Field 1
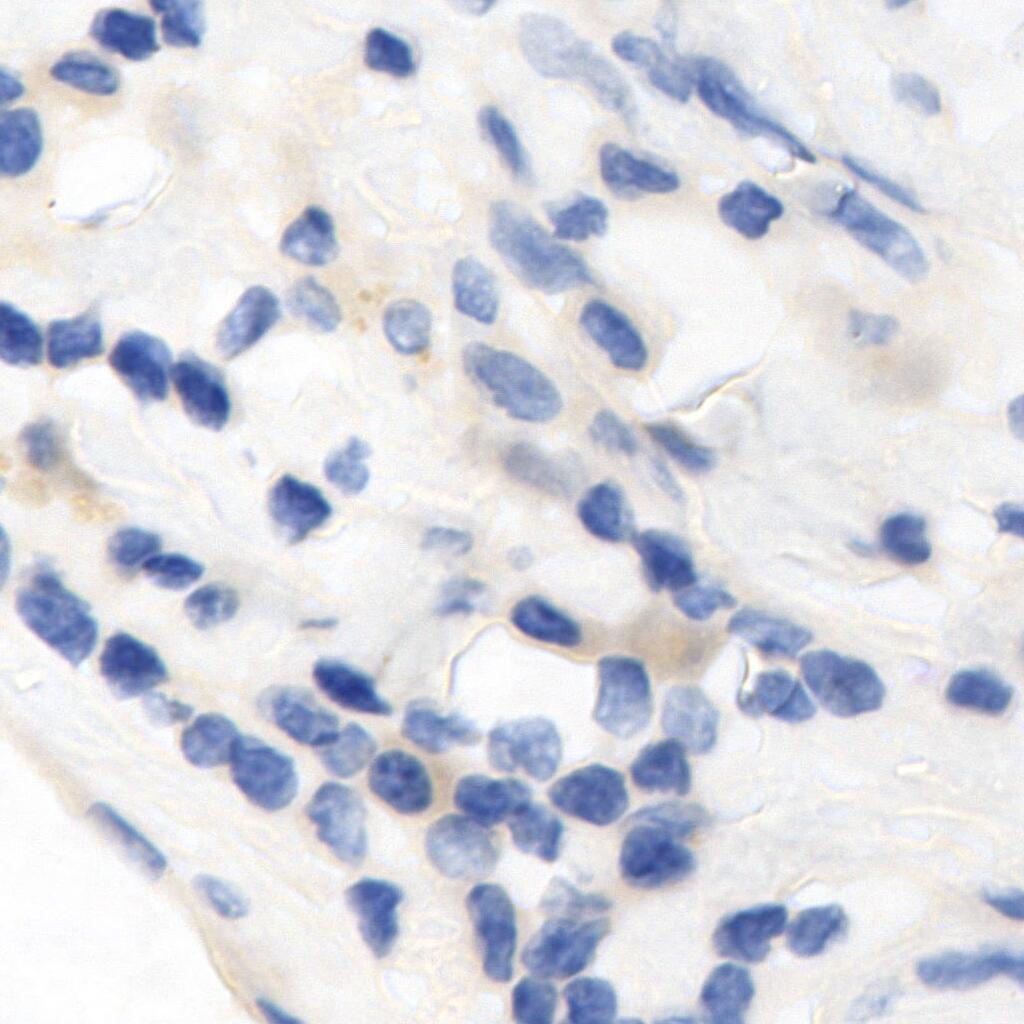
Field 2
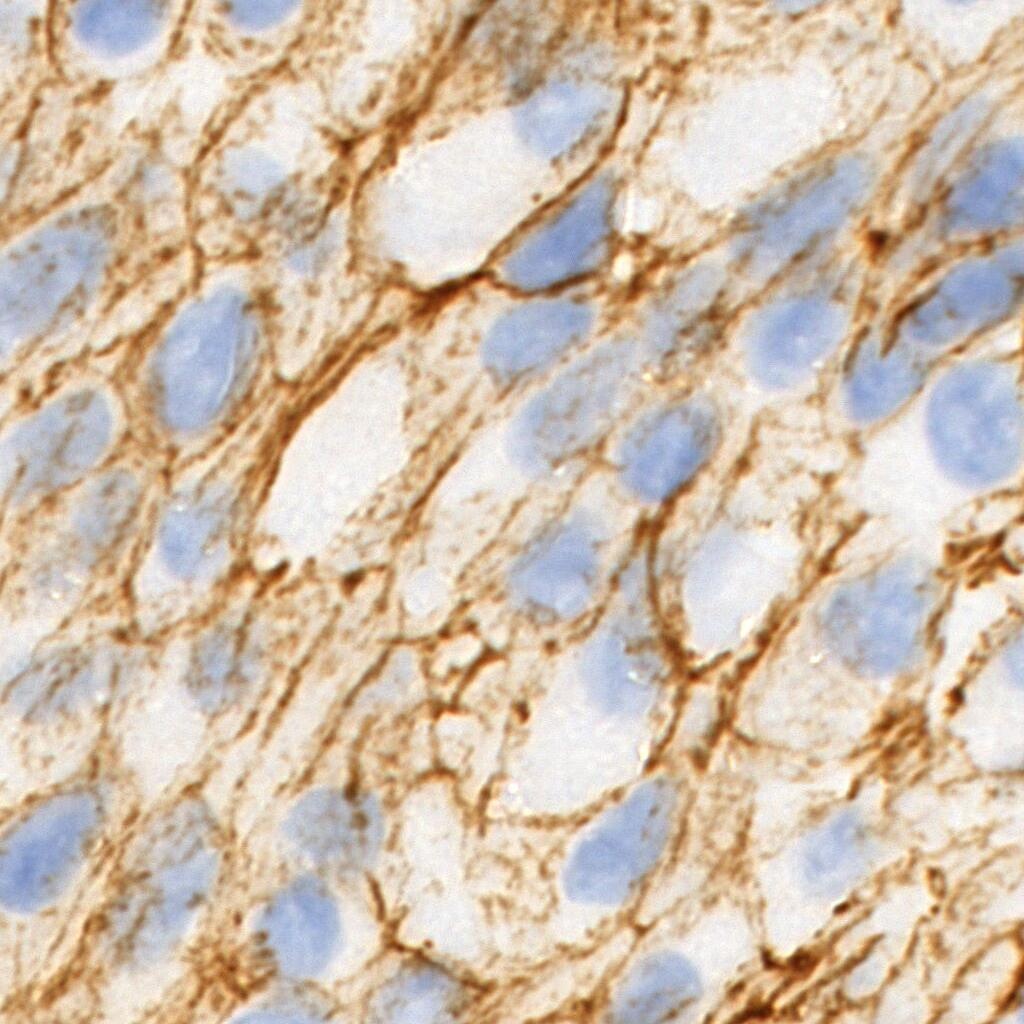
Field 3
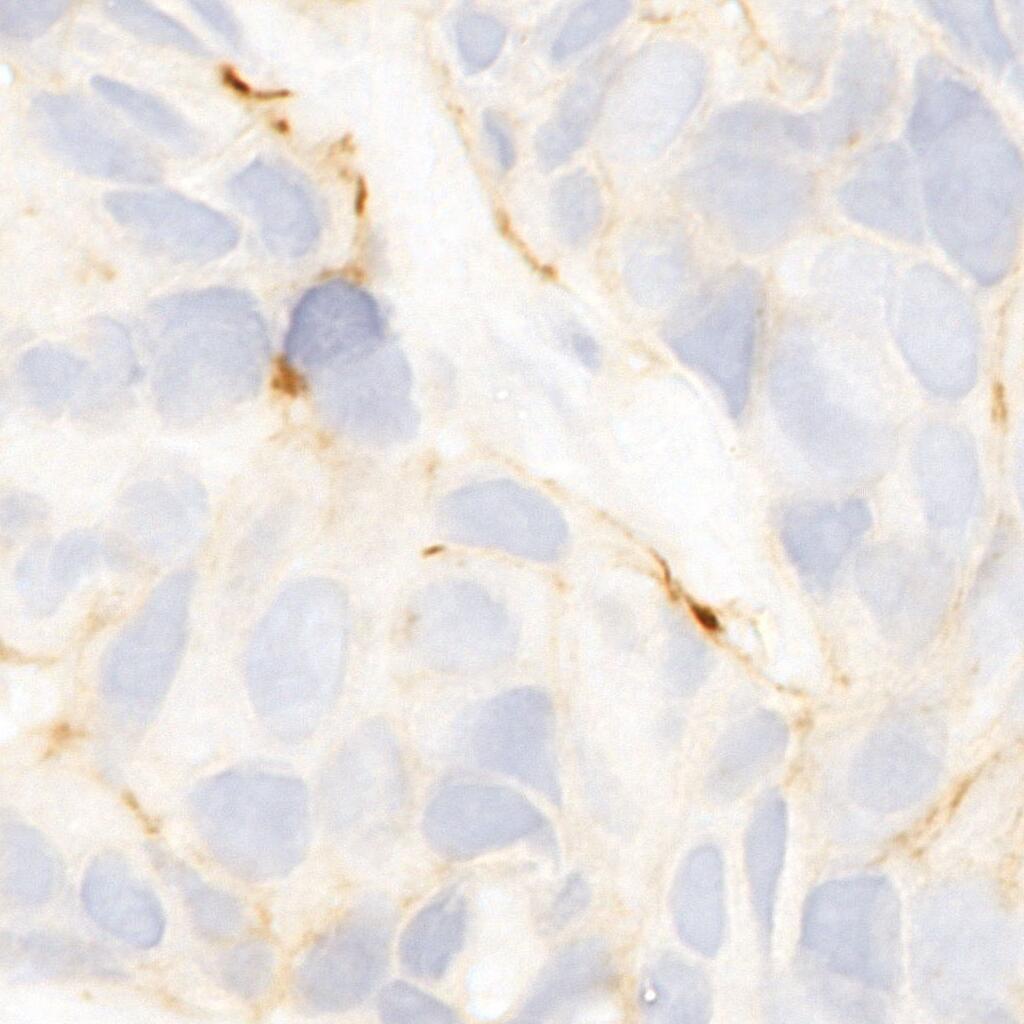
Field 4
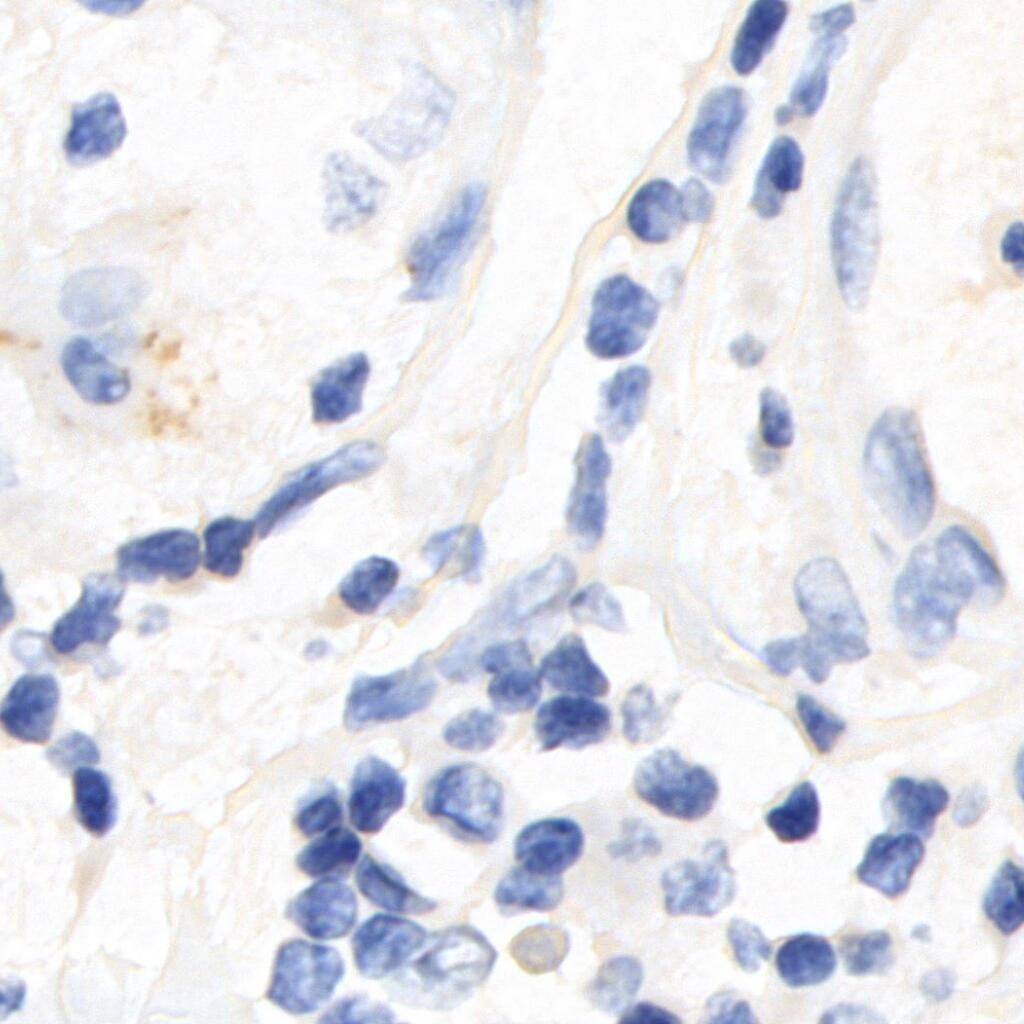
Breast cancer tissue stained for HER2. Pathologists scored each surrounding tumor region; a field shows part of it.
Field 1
IHC score of the tumor region: 0
Interpretation: negative
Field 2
HER2 score of the region: 2+
Interpretation: equivocal
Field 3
HER2 score of the region: 1+
Interpretation: negative
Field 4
IHC score of the tumor region: 0
Interpretation: negative